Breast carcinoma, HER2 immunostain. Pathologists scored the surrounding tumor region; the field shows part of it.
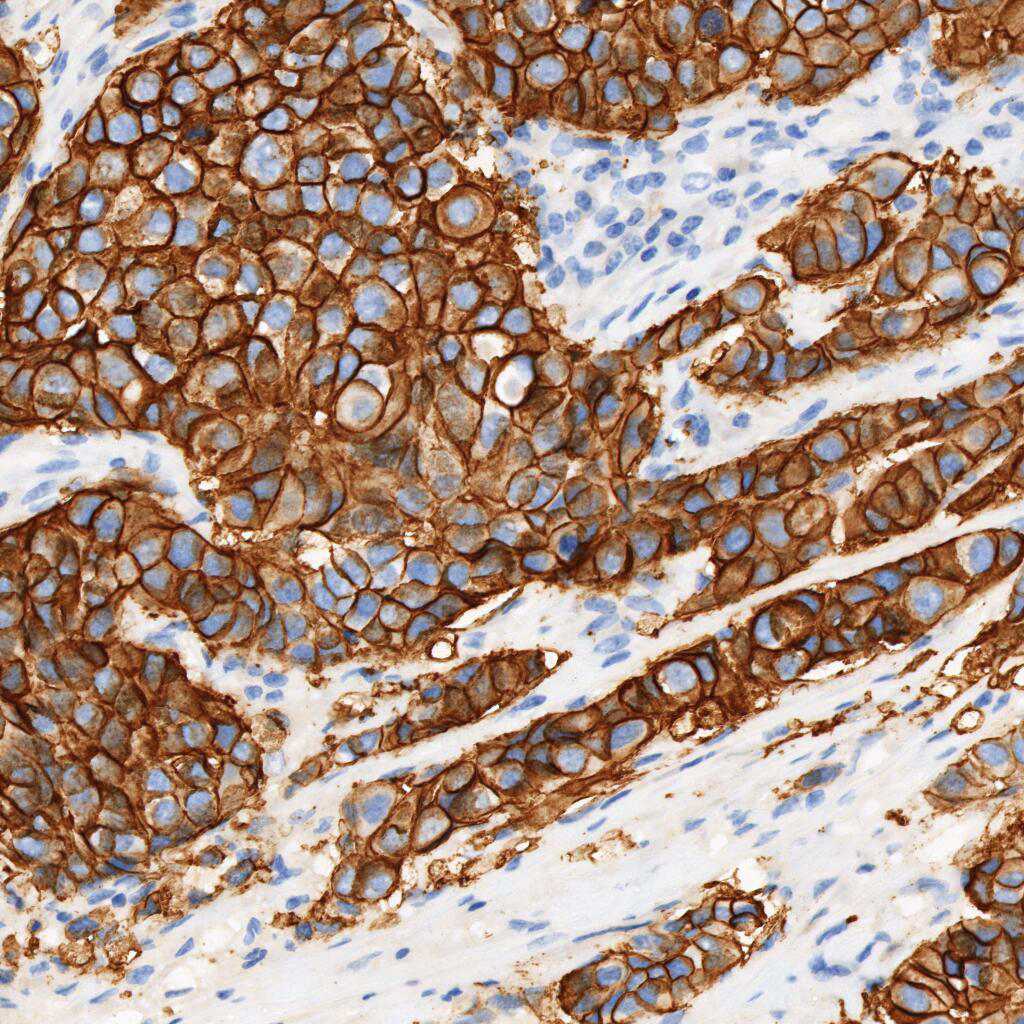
{"region_her2_ihc_score": "3+", "interpretation": "positive"}